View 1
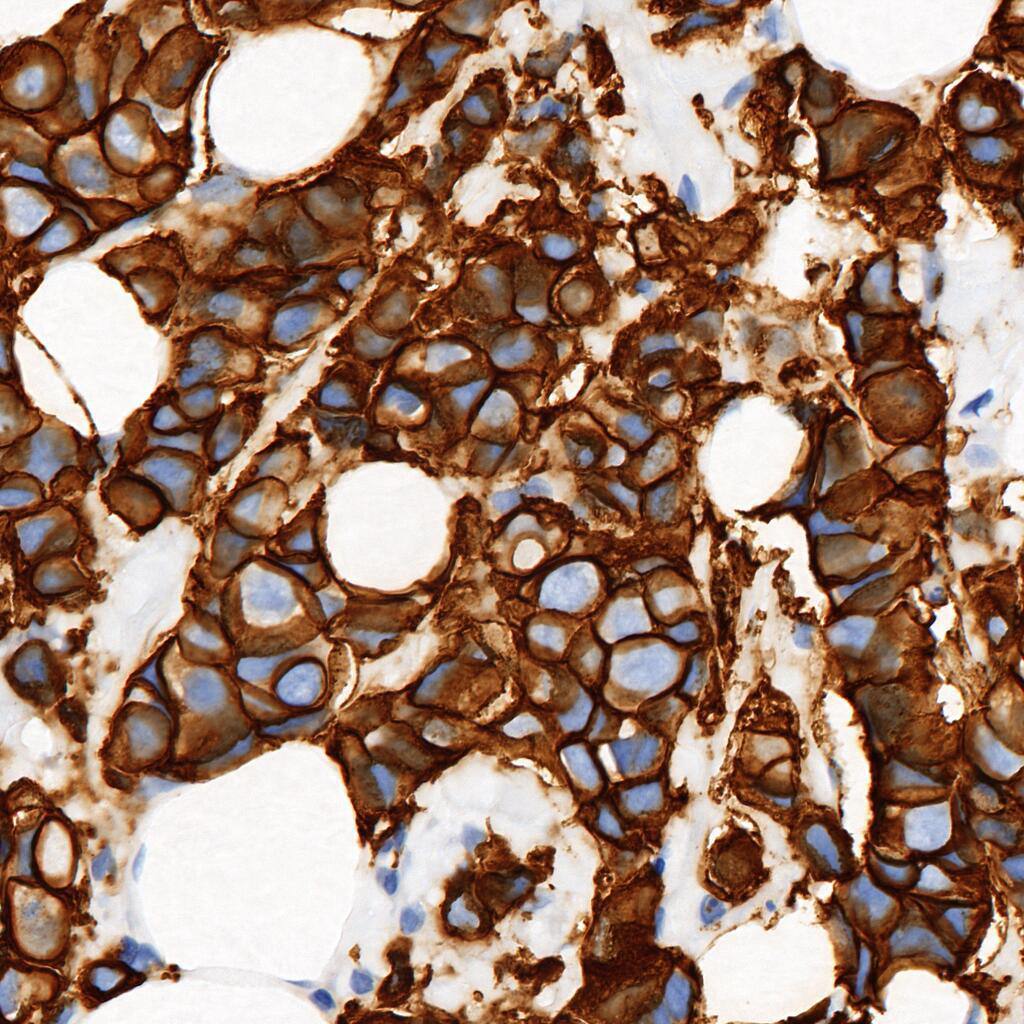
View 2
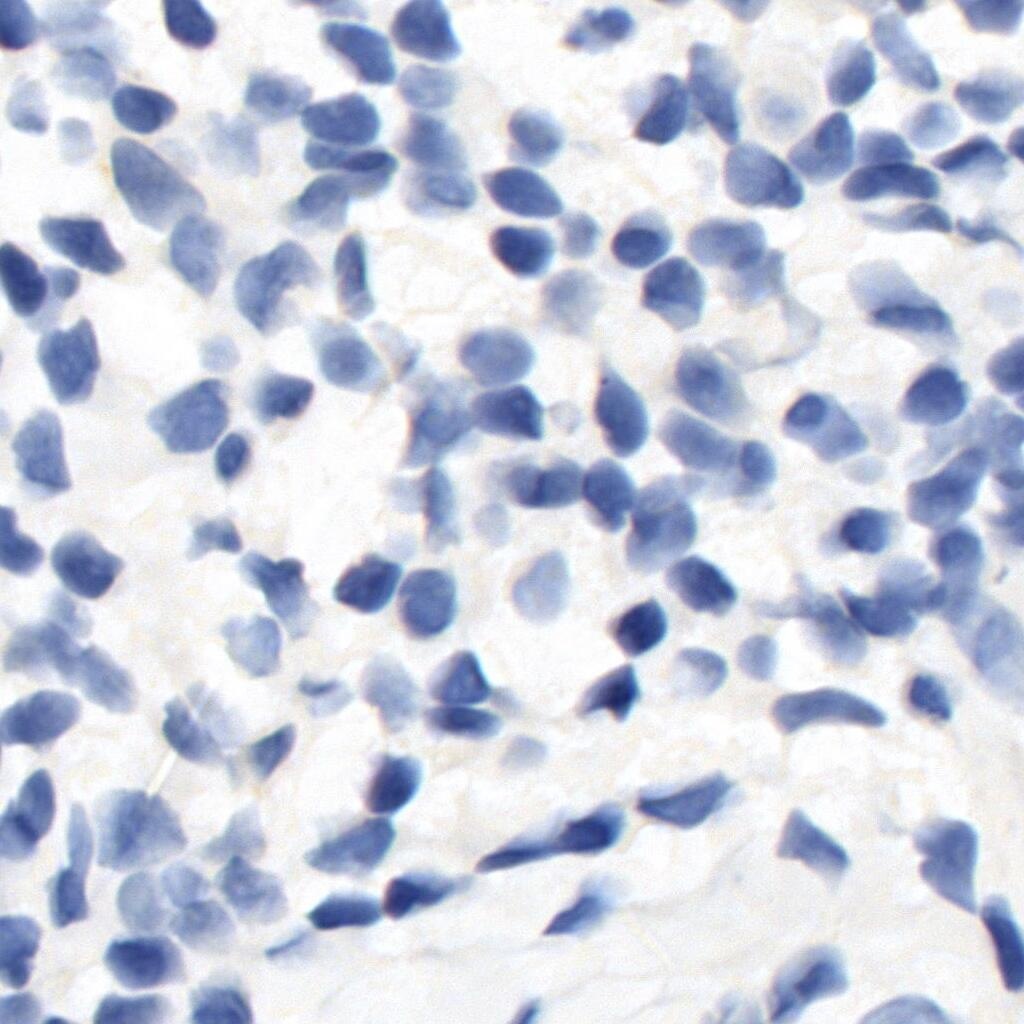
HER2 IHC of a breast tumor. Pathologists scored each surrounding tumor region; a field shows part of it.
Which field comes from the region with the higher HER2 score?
The region of View 1 (3+) scores higher than the region of View 2 (0).
View 1: positive.
View 2: negative.